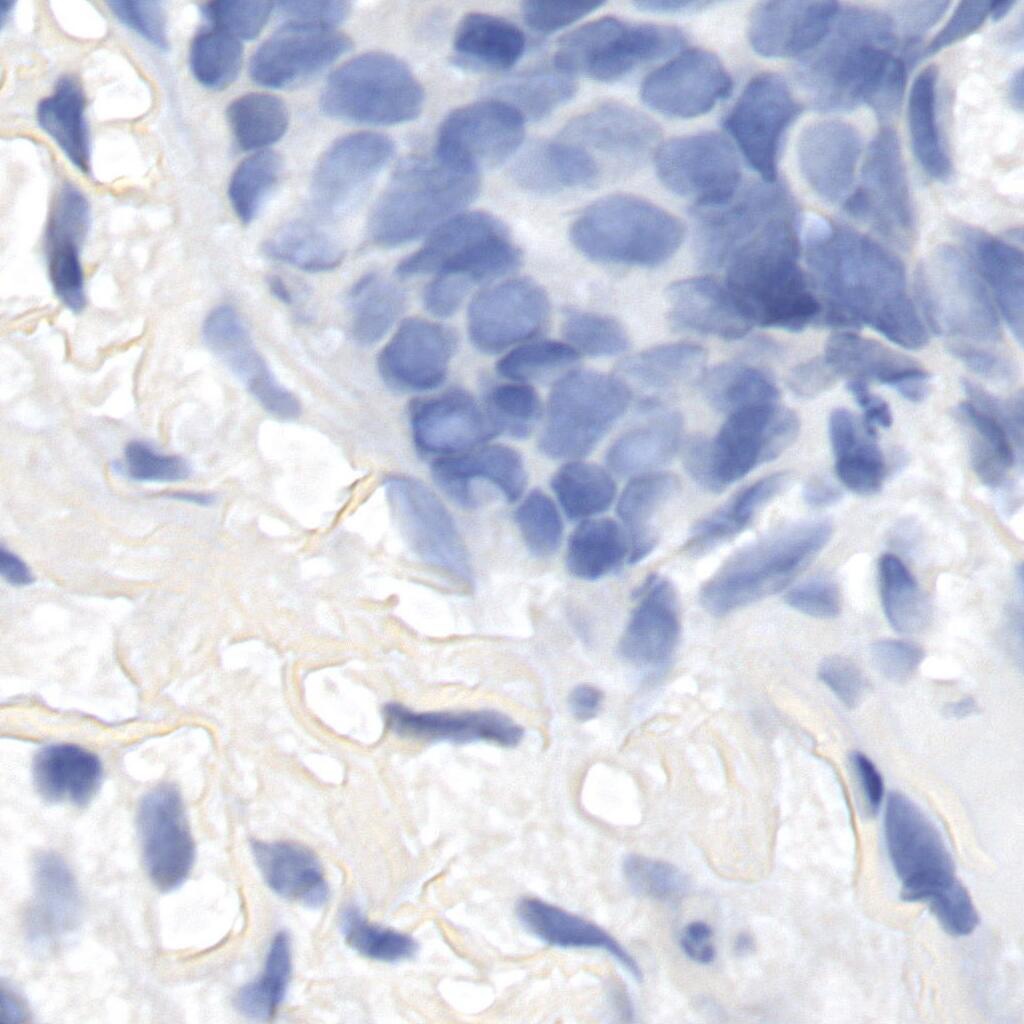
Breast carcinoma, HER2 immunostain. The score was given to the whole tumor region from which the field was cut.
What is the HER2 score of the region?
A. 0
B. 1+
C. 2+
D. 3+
A. 0